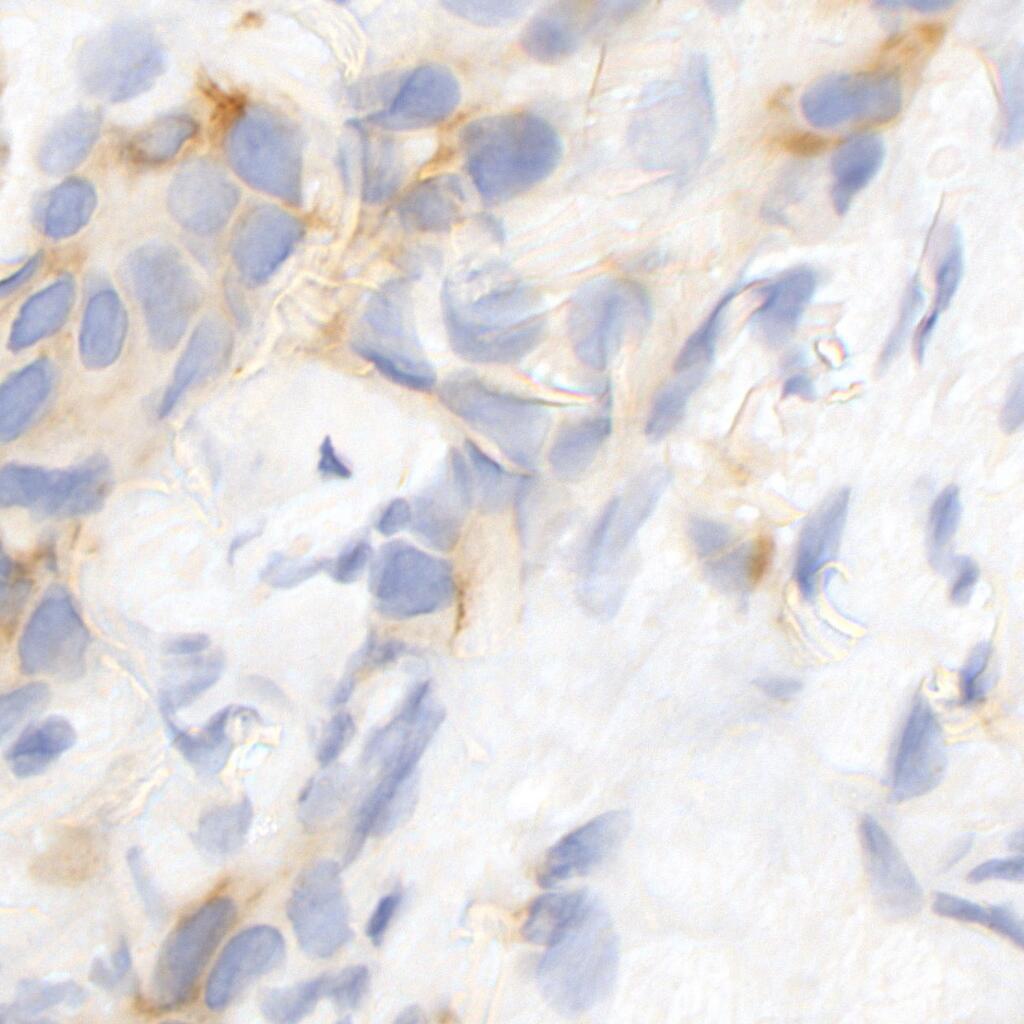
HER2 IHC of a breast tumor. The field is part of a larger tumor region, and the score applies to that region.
IHC score of the tumor region: 1+
Interpretation: negative